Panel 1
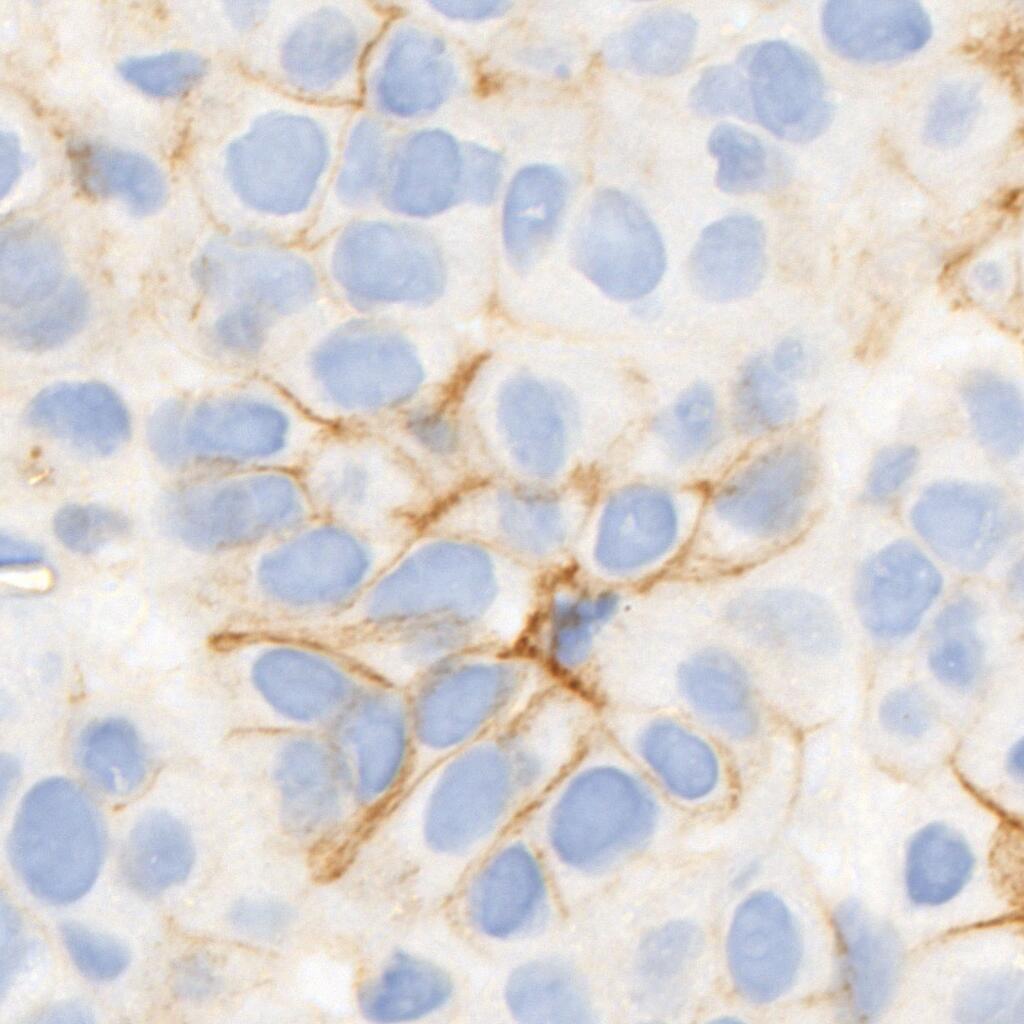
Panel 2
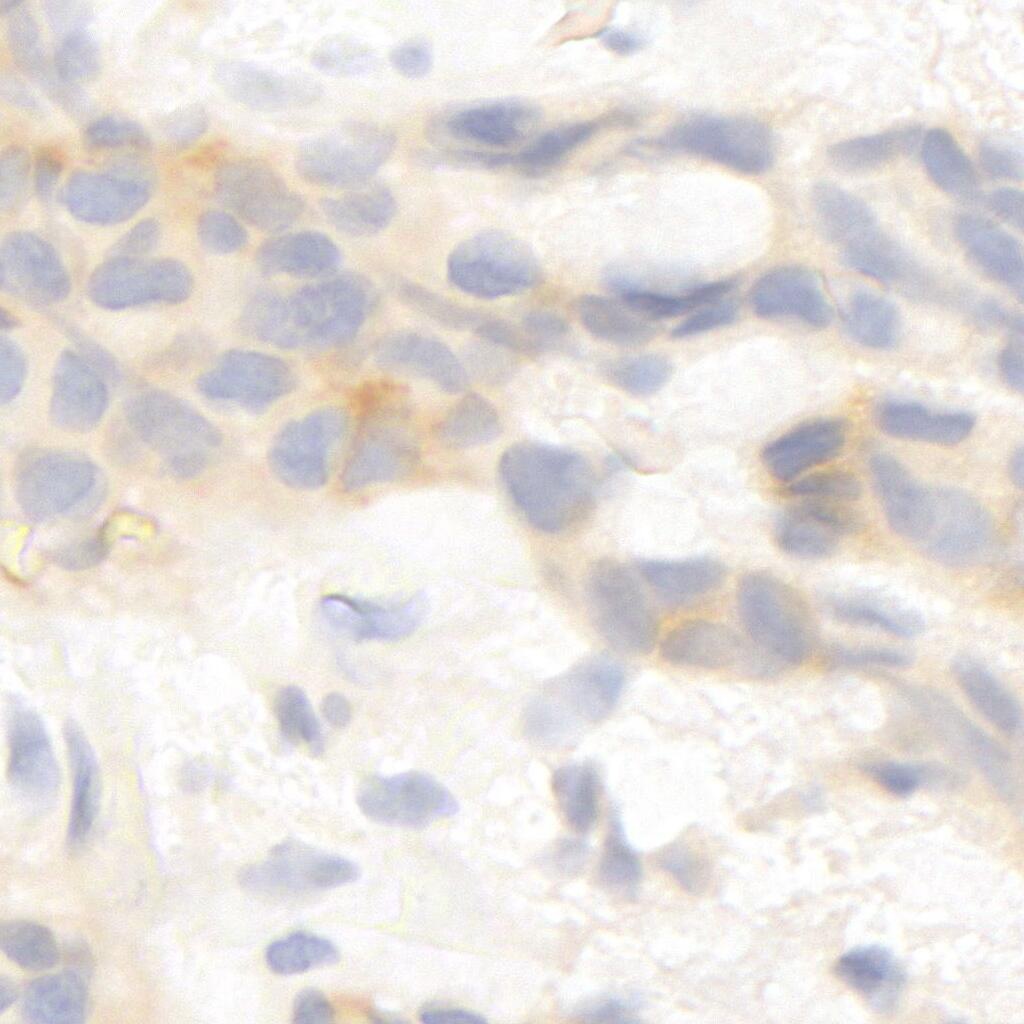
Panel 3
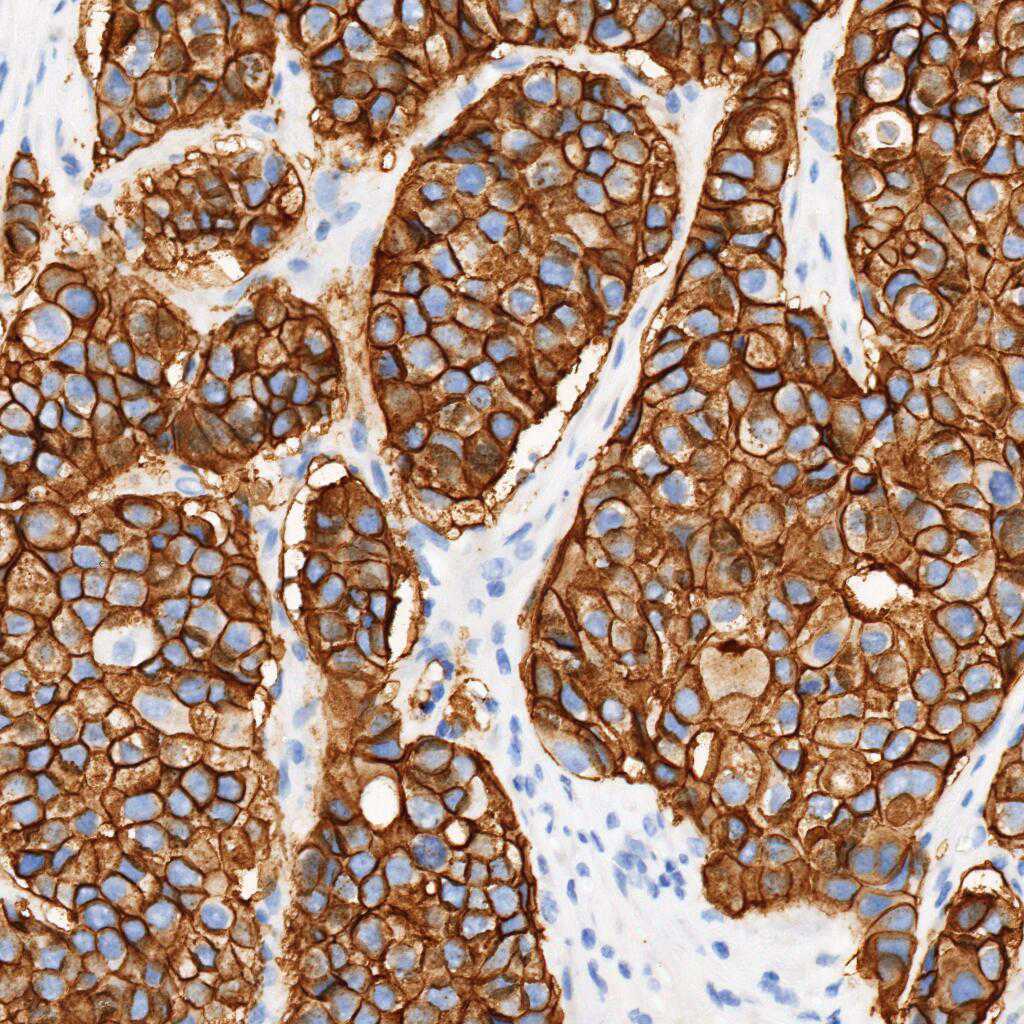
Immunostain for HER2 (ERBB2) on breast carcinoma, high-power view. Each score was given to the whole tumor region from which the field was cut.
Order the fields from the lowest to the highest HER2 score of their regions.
Panel 2 (0), Panel 1 (1+), Panel 3 (3+).
Panel 1: negative.
Panel 2: negative.
Panel 3: positive.